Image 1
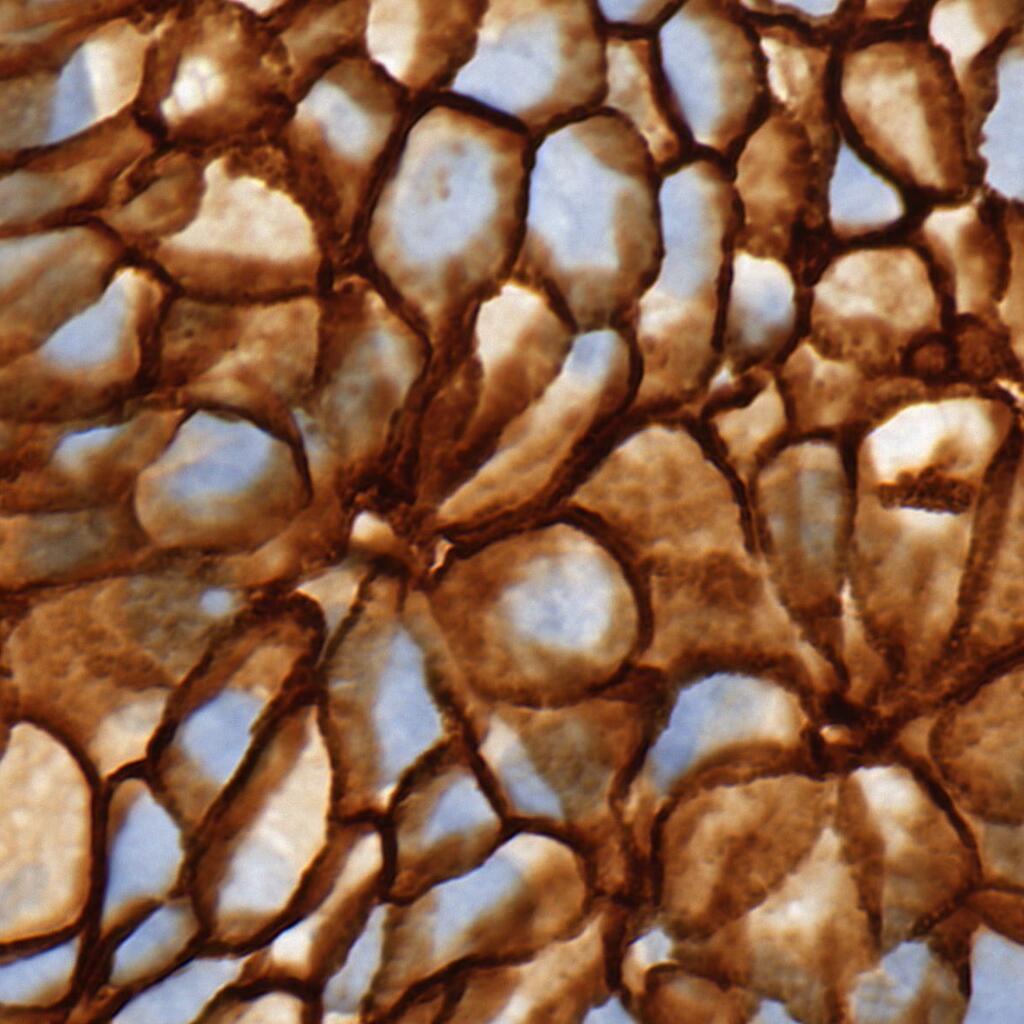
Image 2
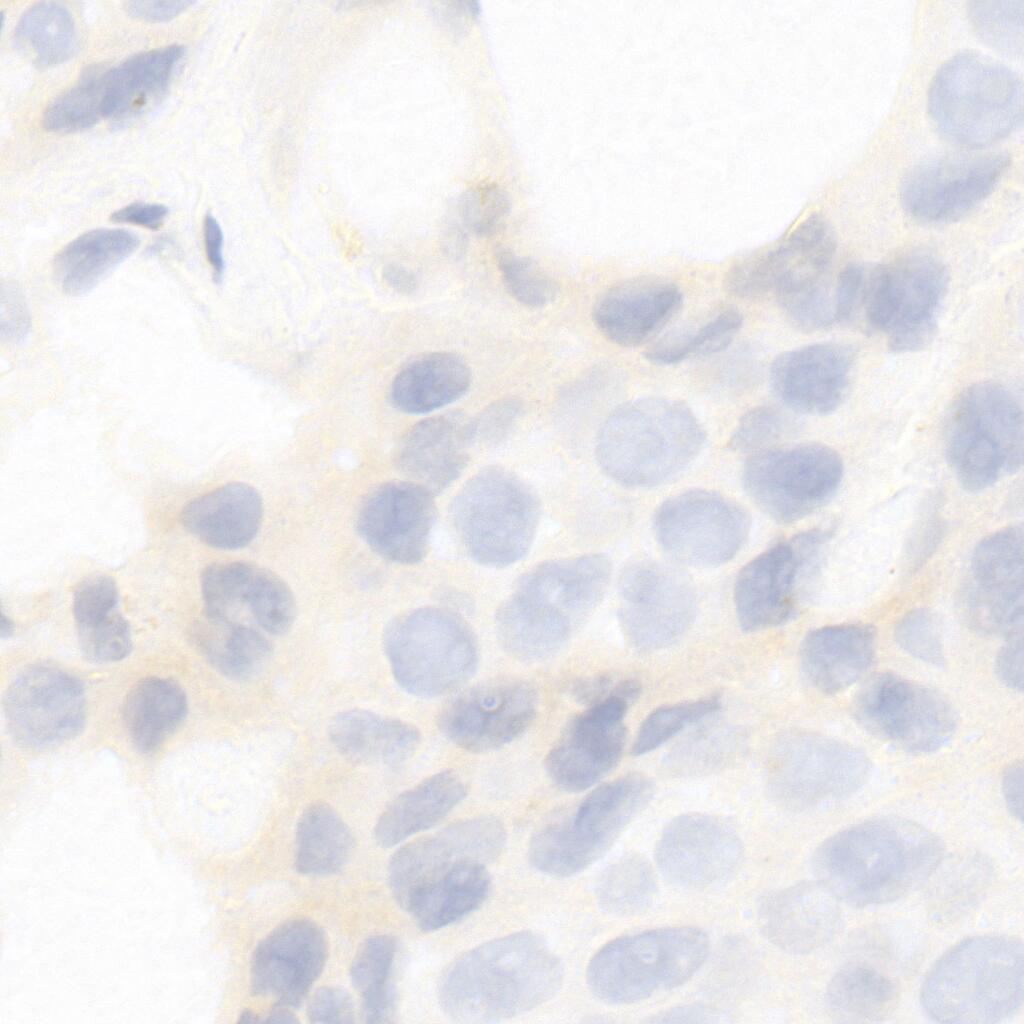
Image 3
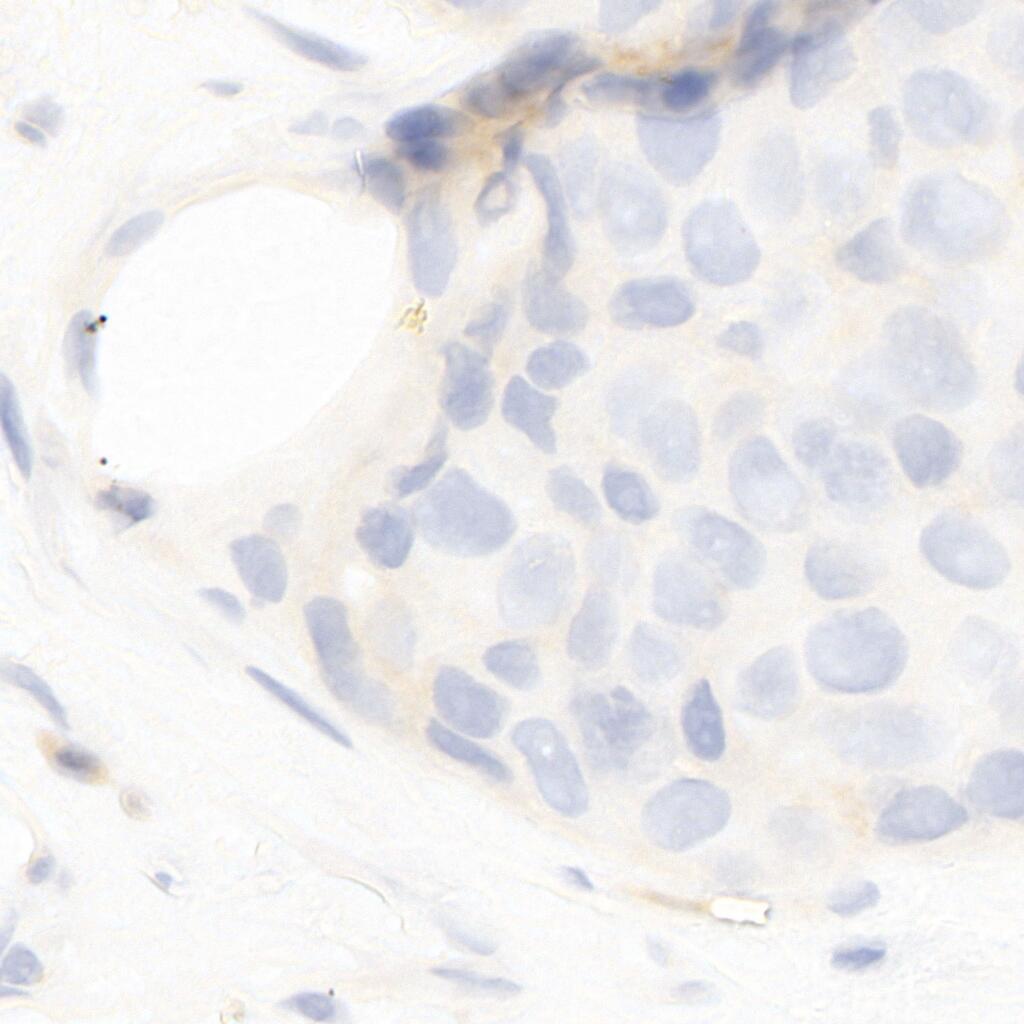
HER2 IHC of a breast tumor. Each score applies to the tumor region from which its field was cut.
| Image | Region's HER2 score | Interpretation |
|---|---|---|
| 1 | 3+ | positive |
| 2 | 0 | negative |
| 3 | 0 | negative |